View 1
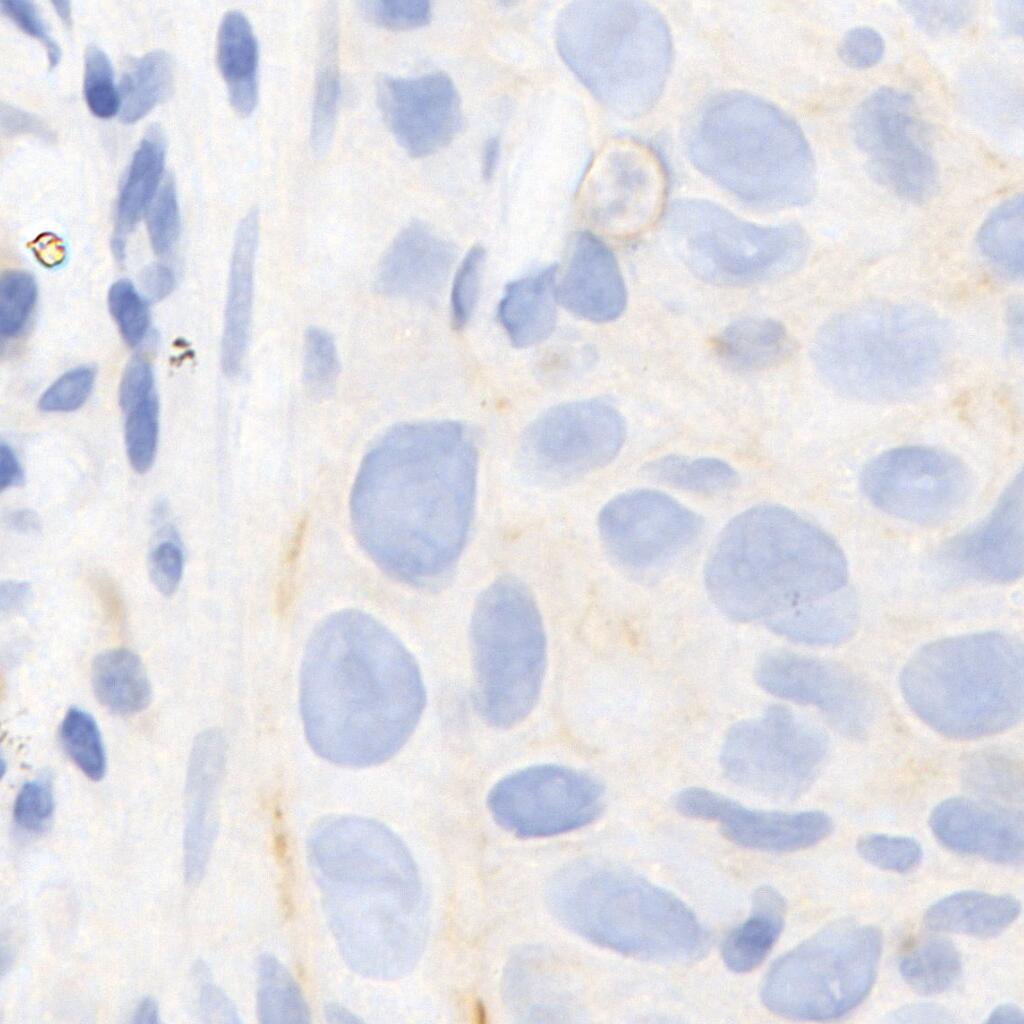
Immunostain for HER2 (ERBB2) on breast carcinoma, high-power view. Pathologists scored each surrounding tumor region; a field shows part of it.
HER2 score of the region: 0, negative. One field does not decide a patient's score, which is read over all tumor cells in the specimen.
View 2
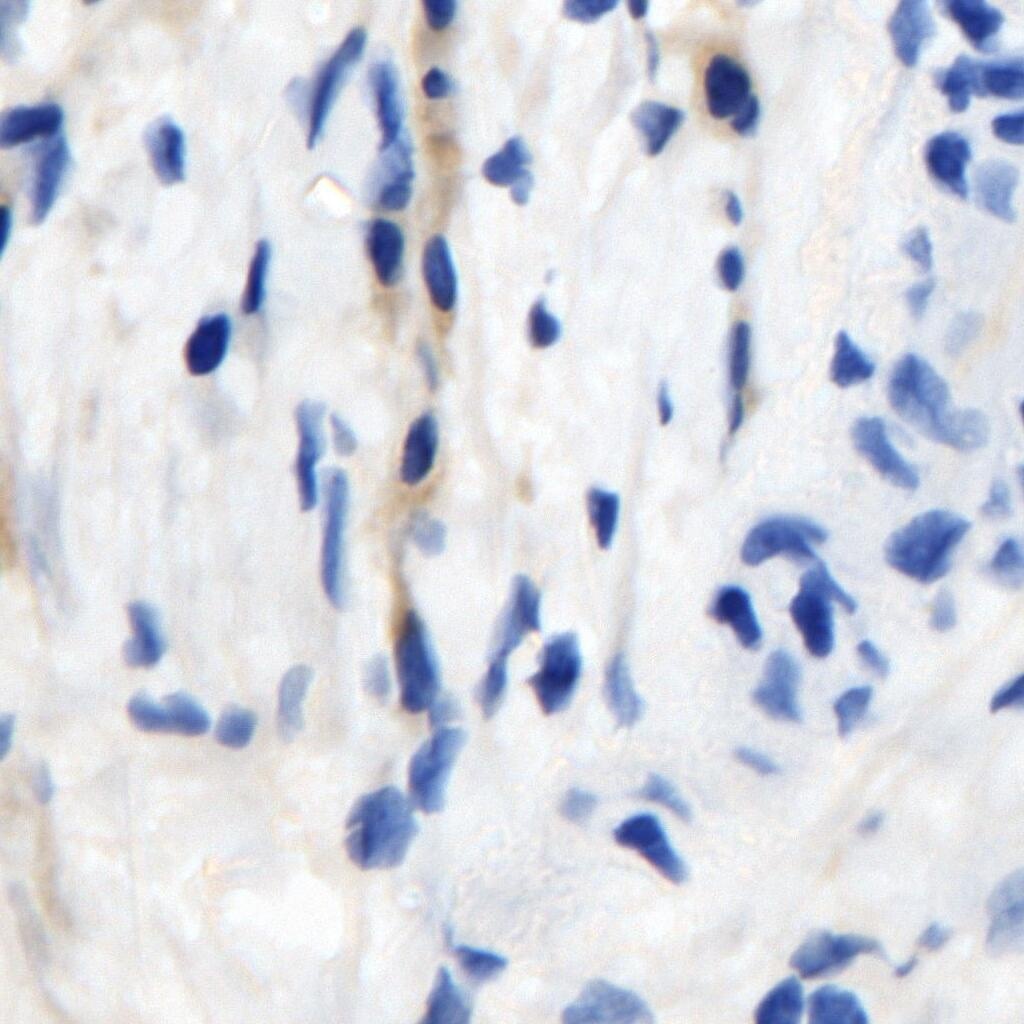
Region's HER2 IHC score: 0 (negative).